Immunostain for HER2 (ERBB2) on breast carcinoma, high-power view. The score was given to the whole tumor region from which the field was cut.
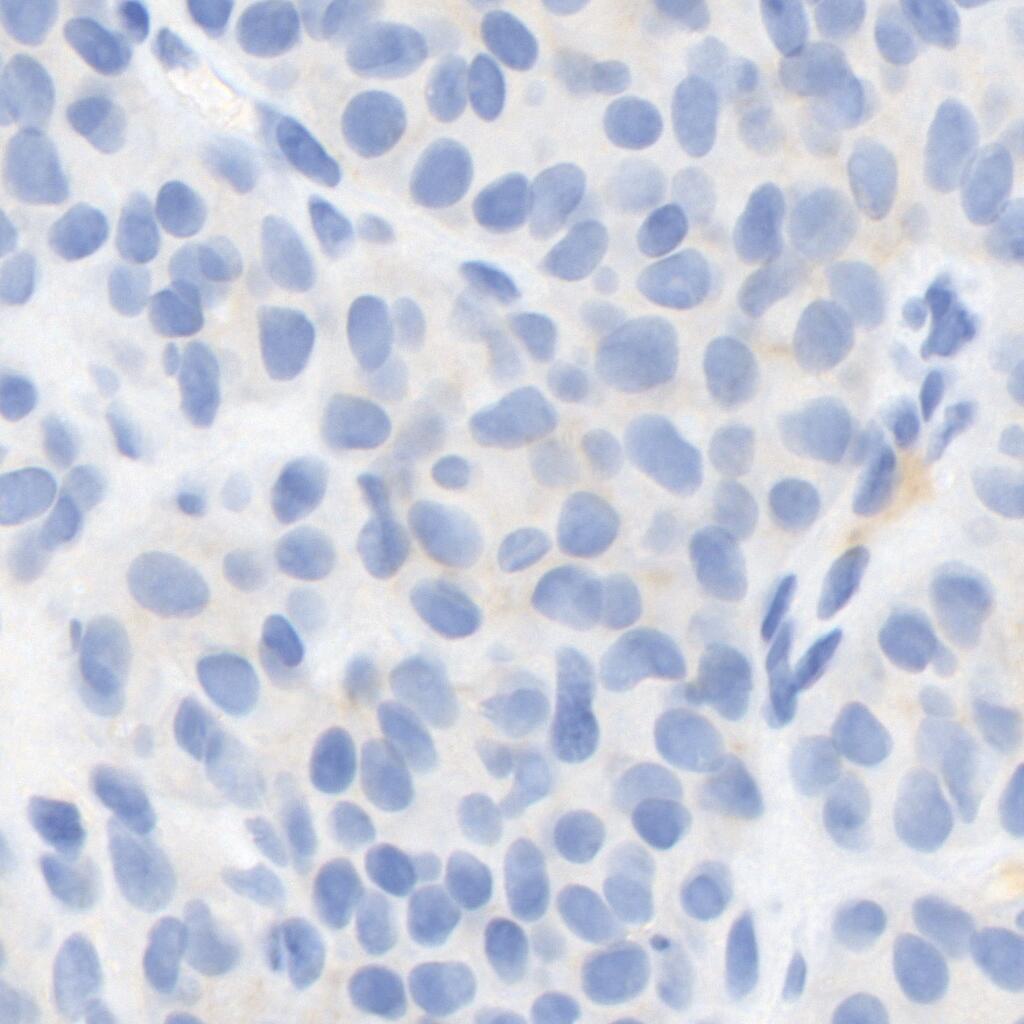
IHC score of the tumor region: 0 (negative).